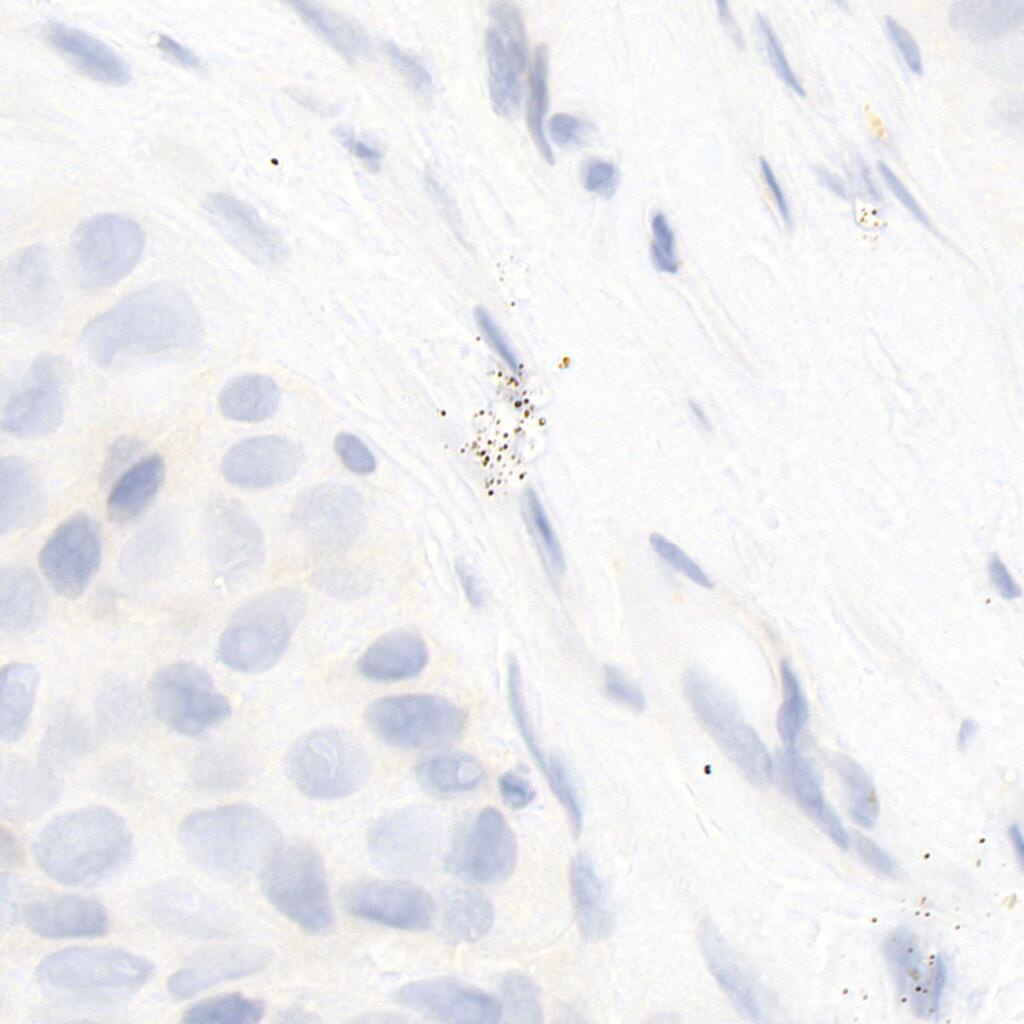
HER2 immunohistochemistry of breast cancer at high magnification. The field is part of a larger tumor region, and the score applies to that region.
IHC score of the tumor region: 0
Interpretation: negative